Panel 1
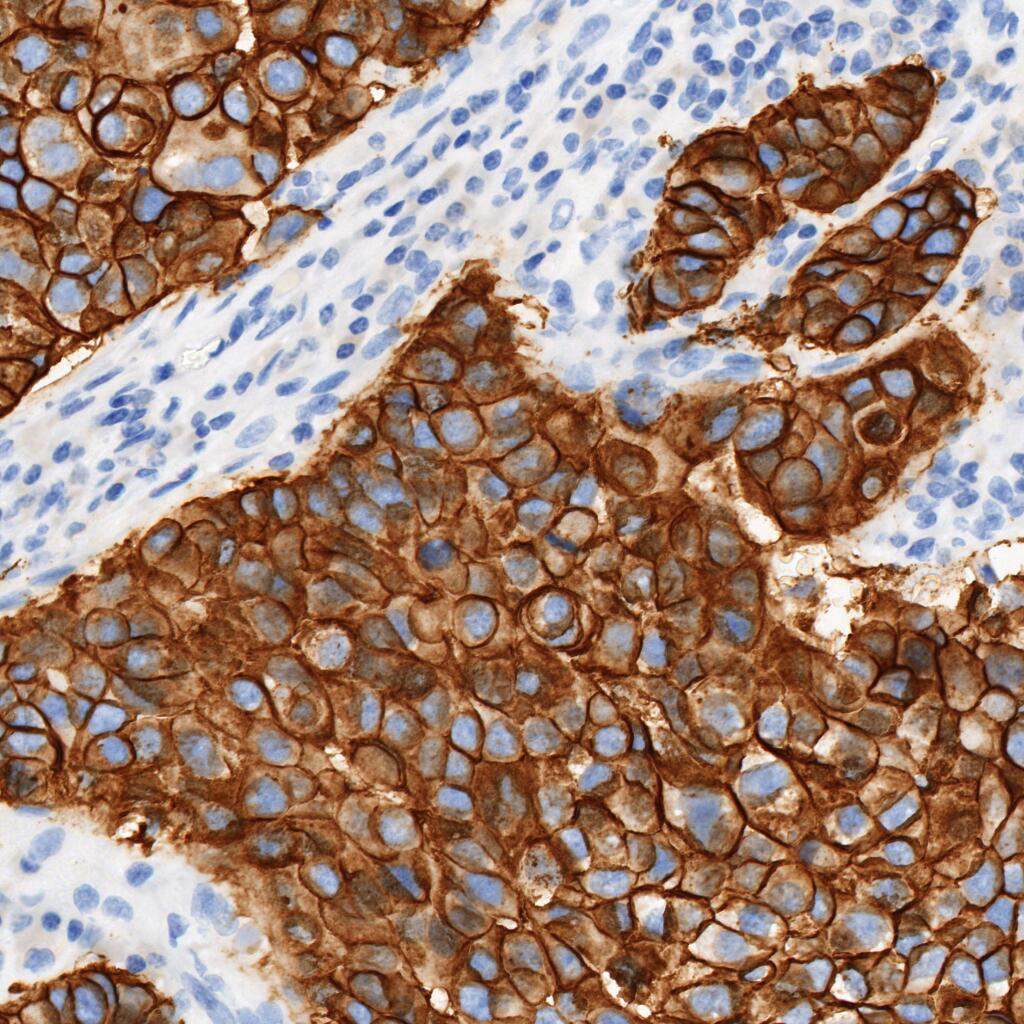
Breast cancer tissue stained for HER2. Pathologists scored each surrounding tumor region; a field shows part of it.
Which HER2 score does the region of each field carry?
IHC score of the tumor region: 3+, positive. This score means intense, complete circumferential membrane staining in over 10% of tumor cells. A patient's HER2 score is read over the whole tumor, not one field.
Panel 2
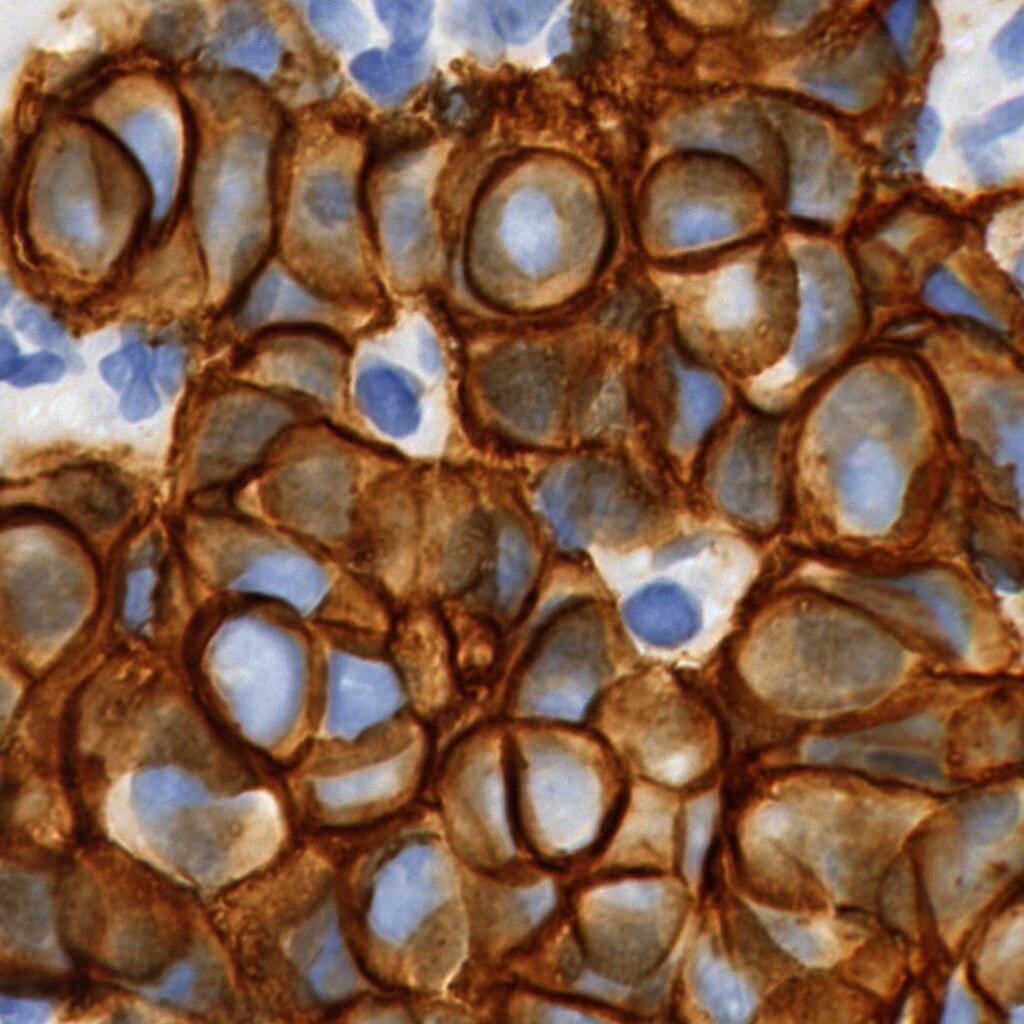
The region scores 3+, which is positive.
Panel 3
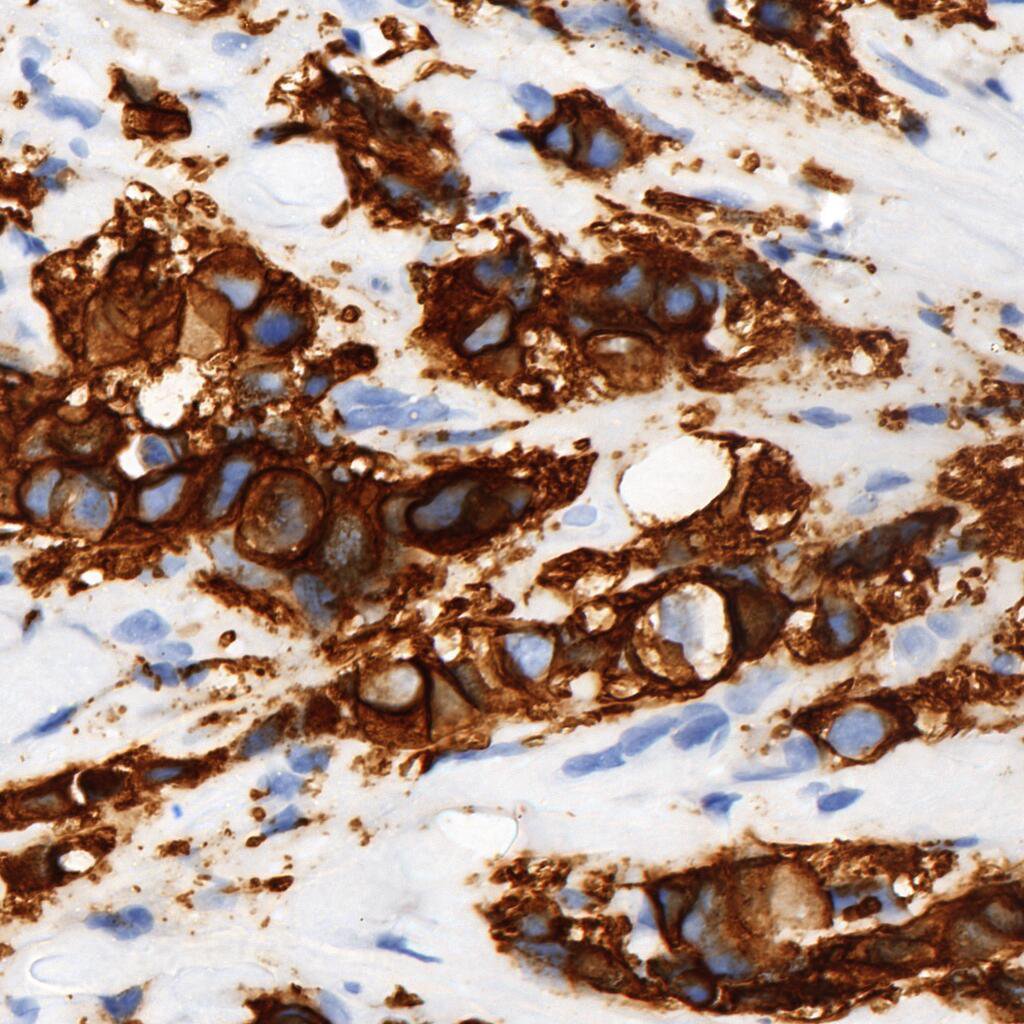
HER2 score of the region: 3+, positive. This score means strong, complete circumferential membrane staining in more than 10% of tumor cells.
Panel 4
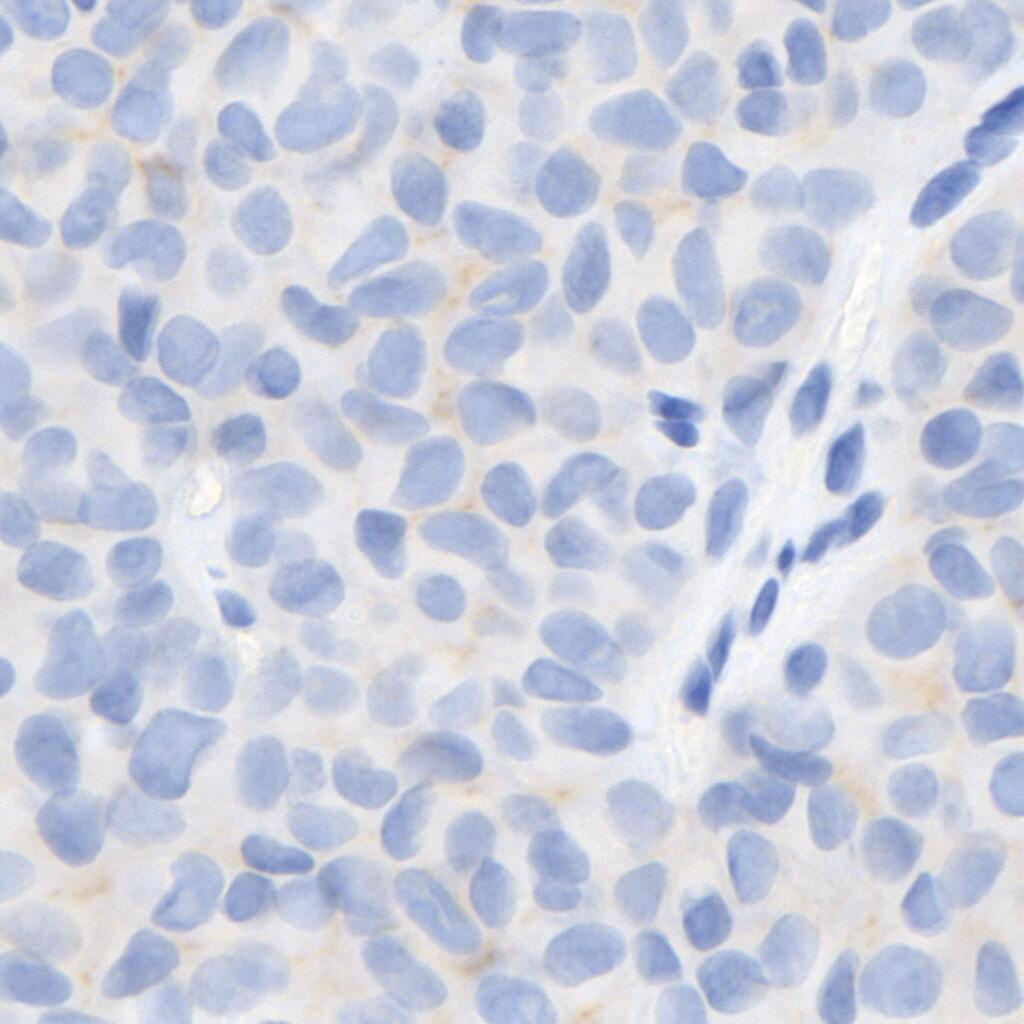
IHC score of the tumor region: 0 (negative).